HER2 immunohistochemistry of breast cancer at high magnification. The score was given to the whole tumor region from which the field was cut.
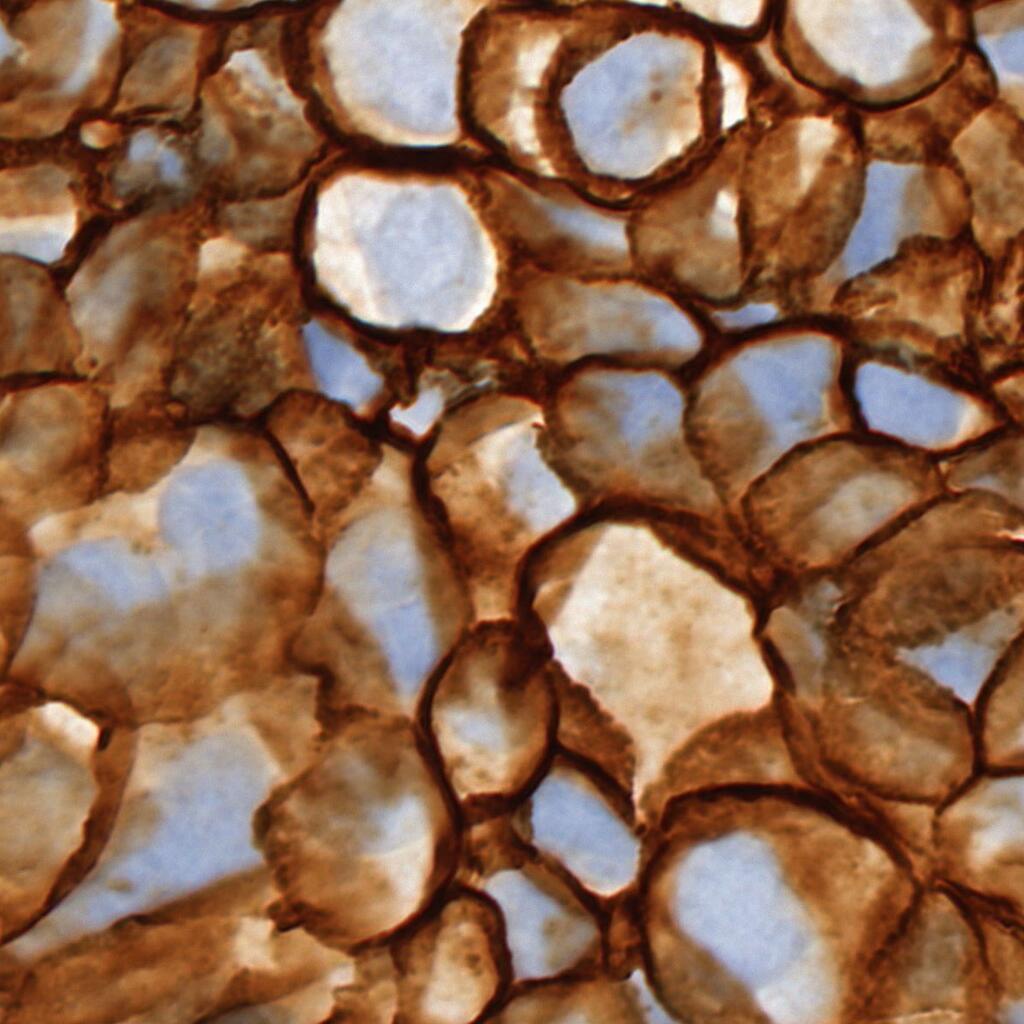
Region's HER2 IHC score: 3+, positive. This score means intense, complete circumferential membrane staining in over 10% of tumor cells.